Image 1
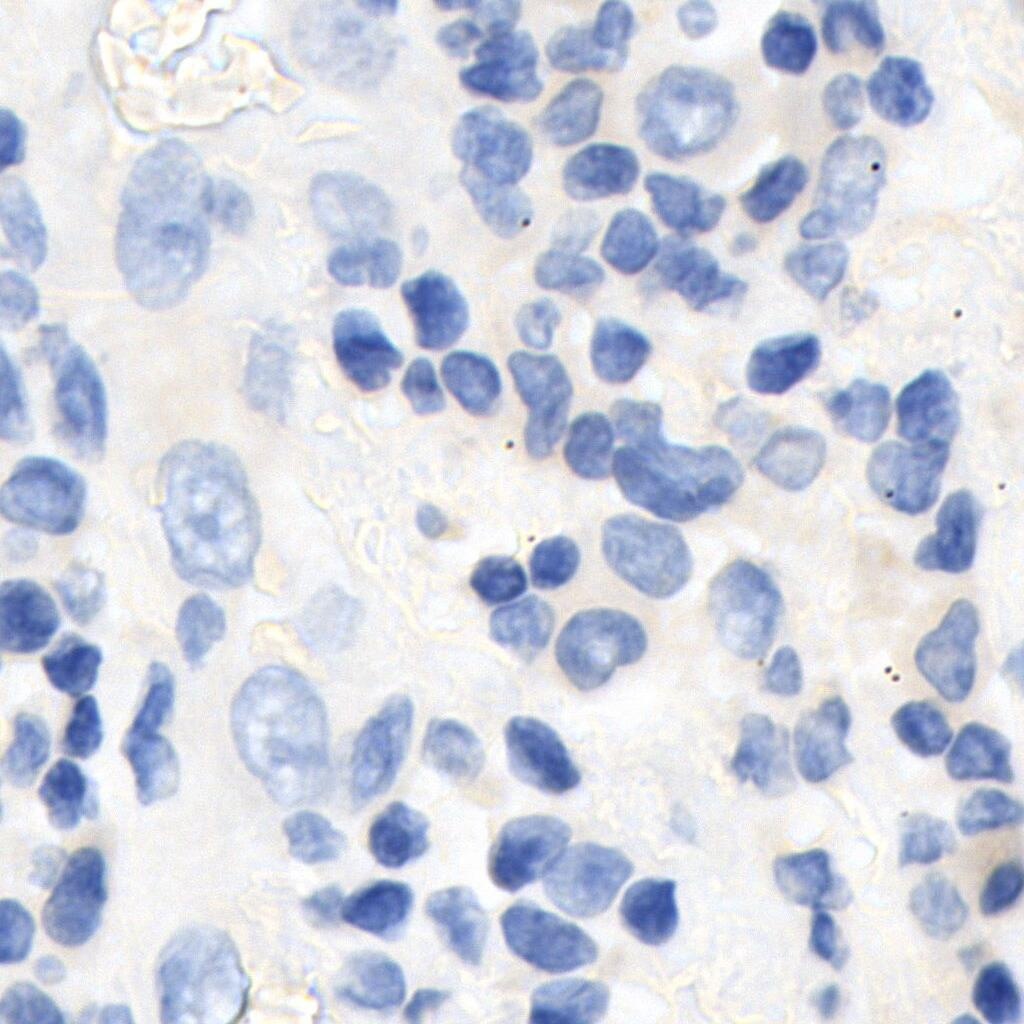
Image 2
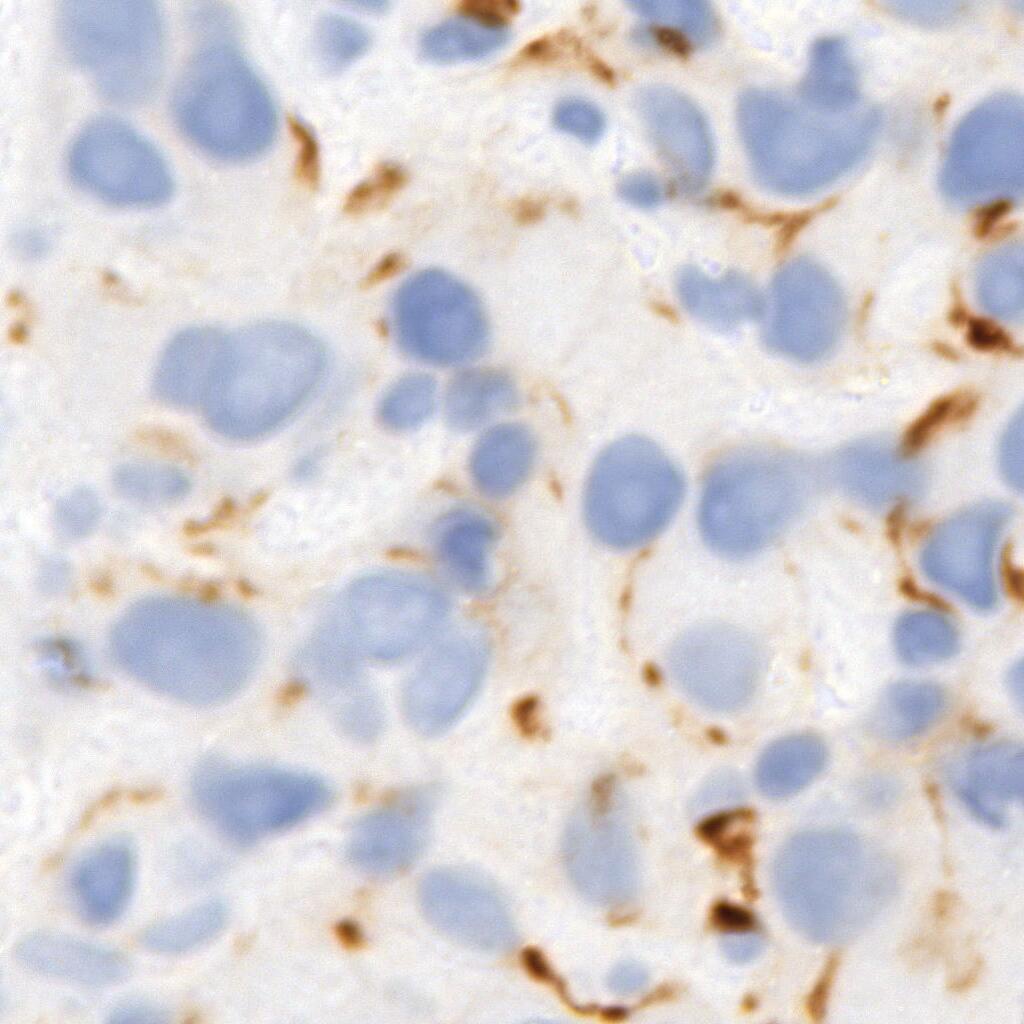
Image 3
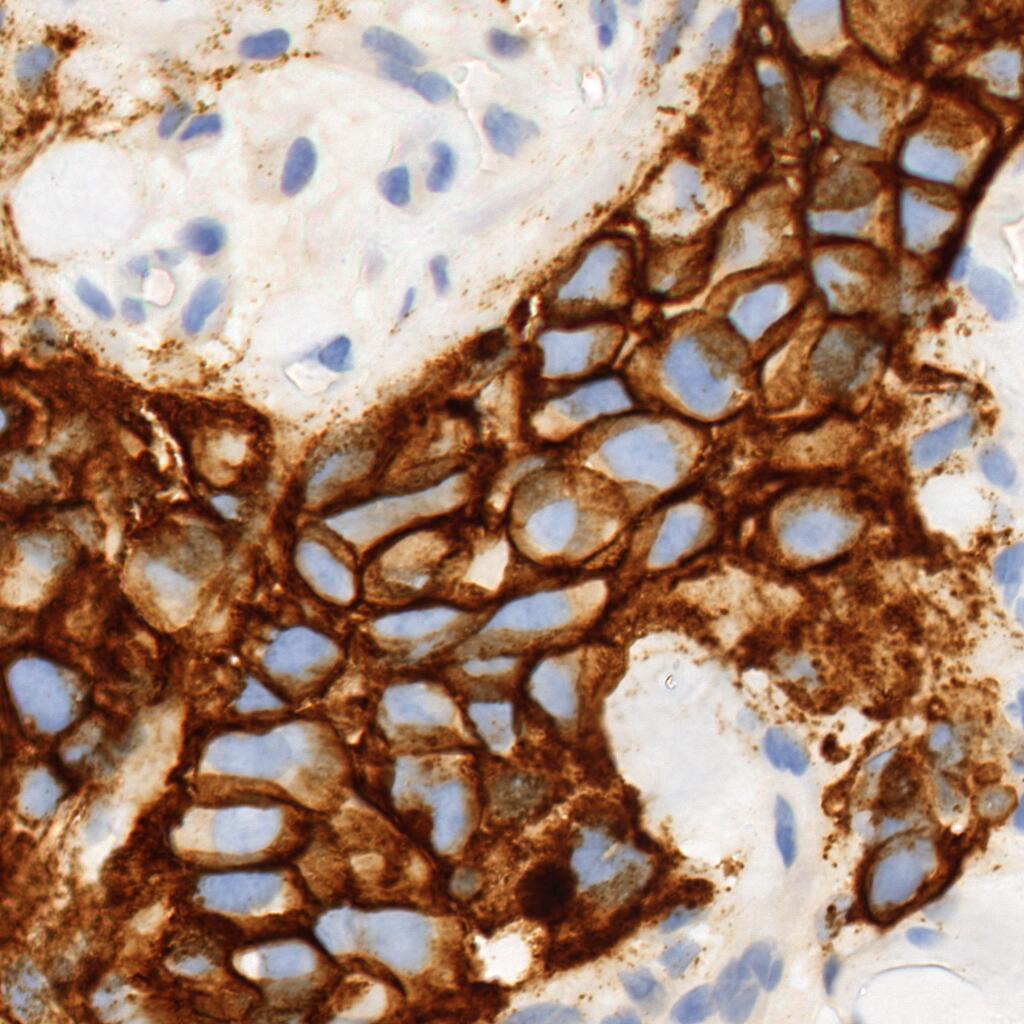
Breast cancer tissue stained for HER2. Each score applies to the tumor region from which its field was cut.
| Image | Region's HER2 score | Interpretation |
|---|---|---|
| 1 | 0 | negative |
| 2 | 1+ | negative |
| 3 | 3+ | positive |